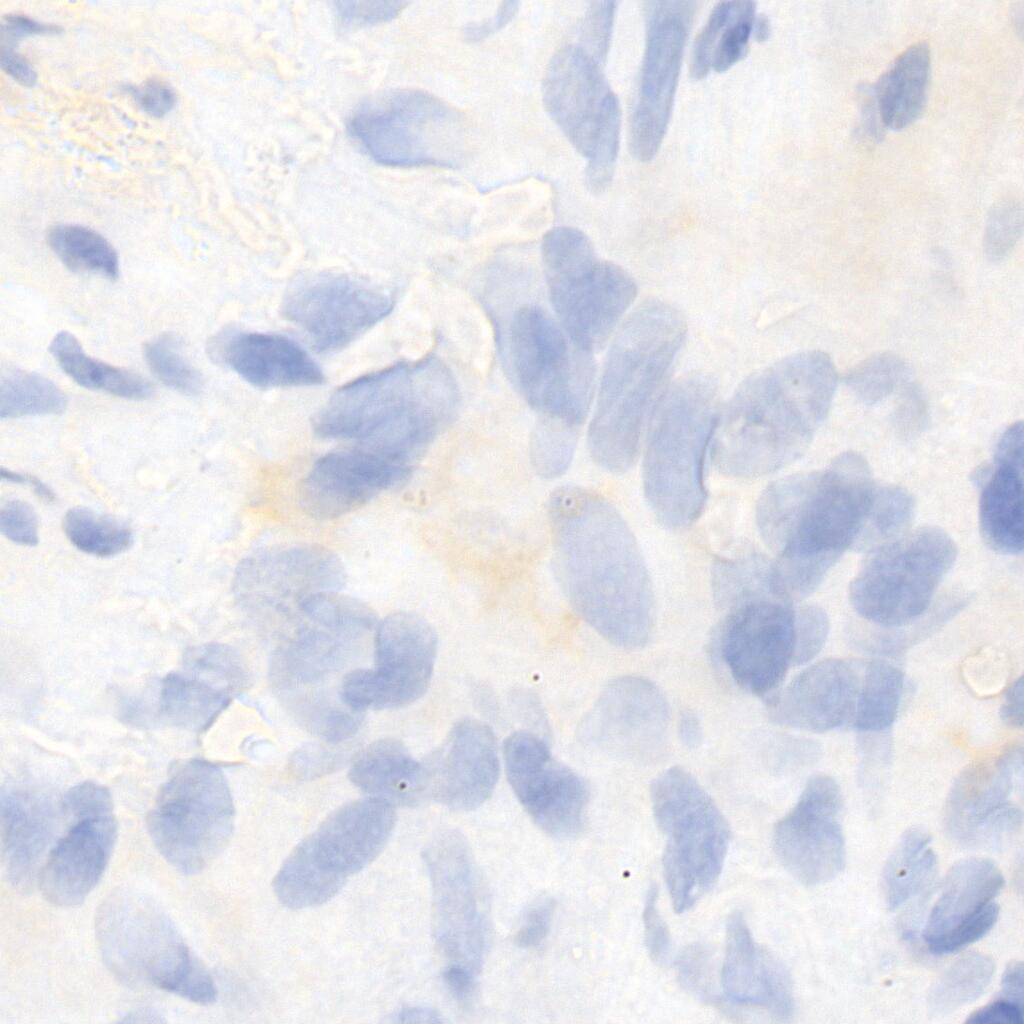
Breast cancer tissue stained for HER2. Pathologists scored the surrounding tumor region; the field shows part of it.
IHC score of the tumor region: 0
Interpretation: negative